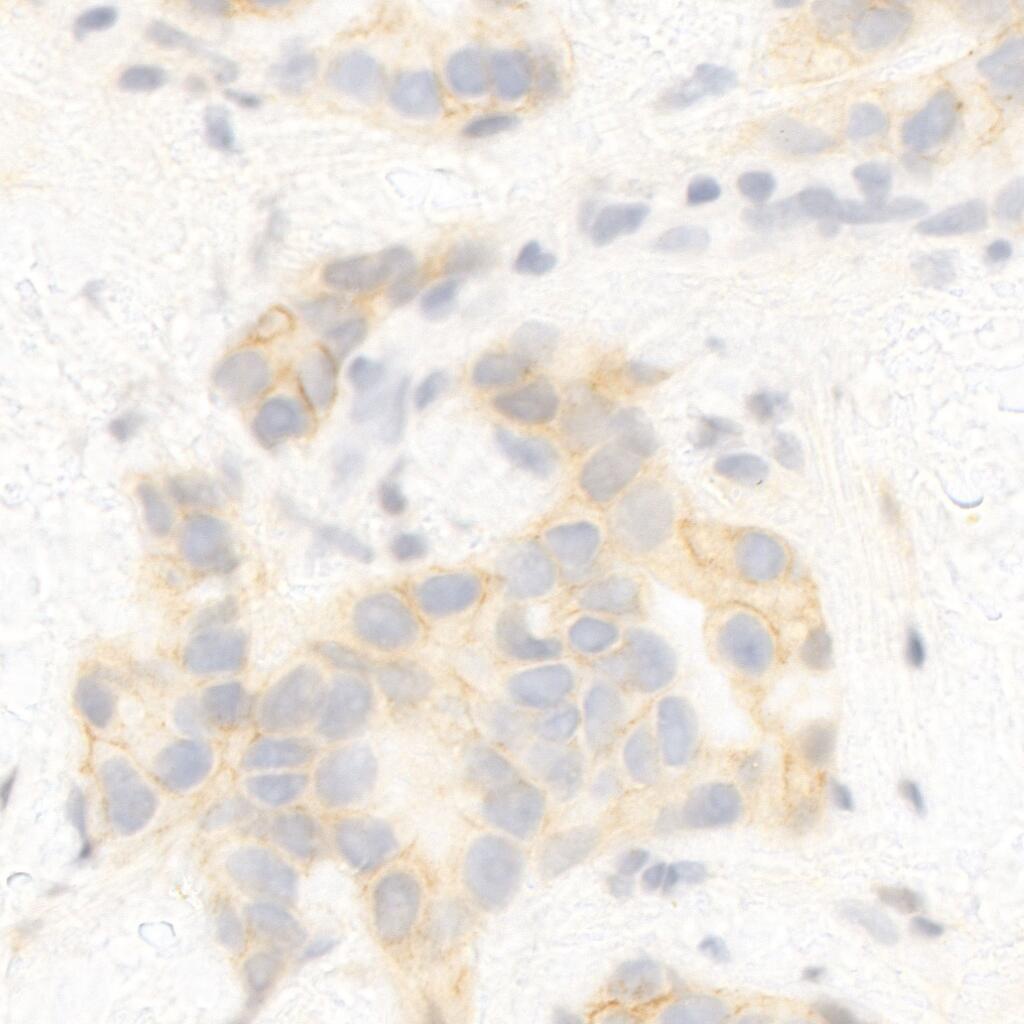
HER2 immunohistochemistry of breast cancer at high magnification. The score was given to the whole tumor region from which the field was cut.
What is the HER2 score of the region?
The region is negative for HER2 by immunohistochemistry (score 1+). A patient's HER2 score is read over the whole tumor, not one field.